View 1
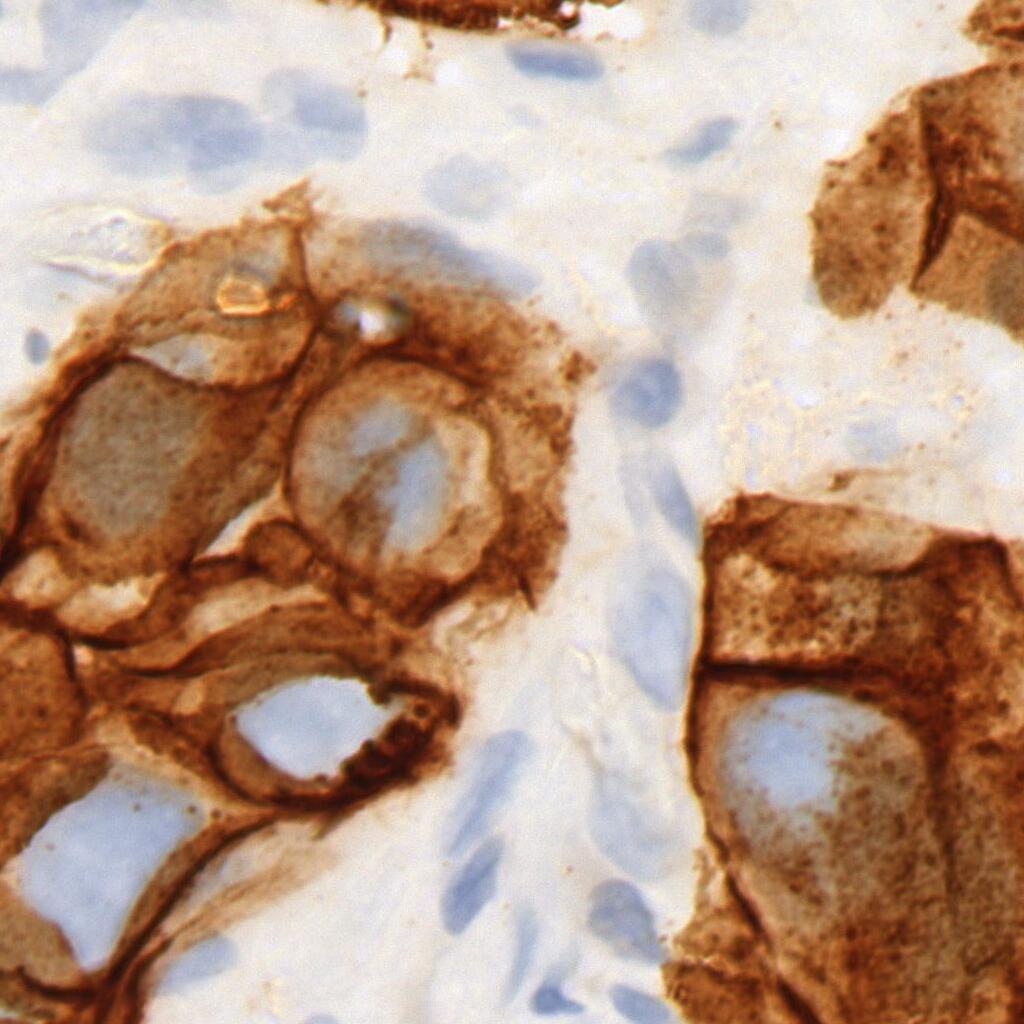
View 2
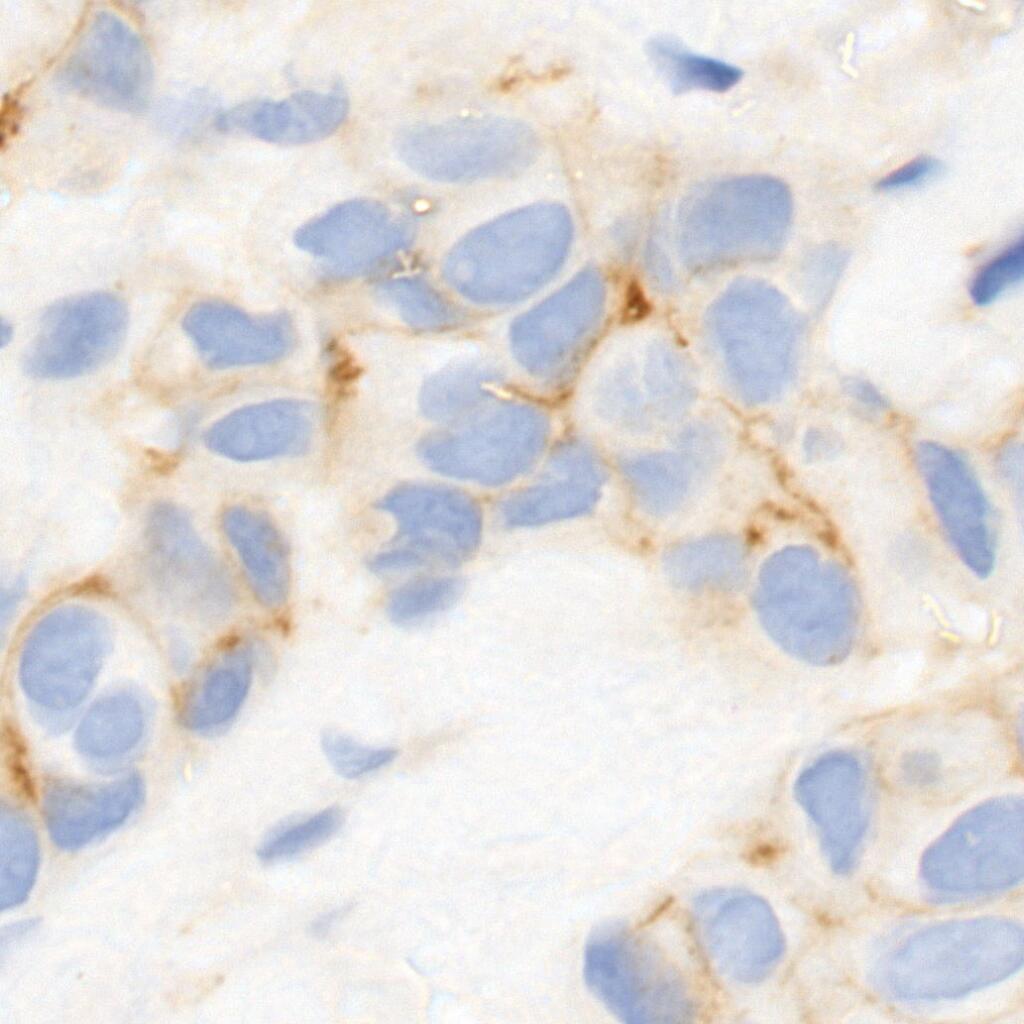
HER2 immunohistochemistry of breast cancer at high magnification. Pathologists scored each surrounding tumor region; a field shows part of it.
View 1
{"region_her2_score": "3+", "interpretation": "positive"}
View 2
{"region_her2_score": "1+", "interpretation": "negative"}